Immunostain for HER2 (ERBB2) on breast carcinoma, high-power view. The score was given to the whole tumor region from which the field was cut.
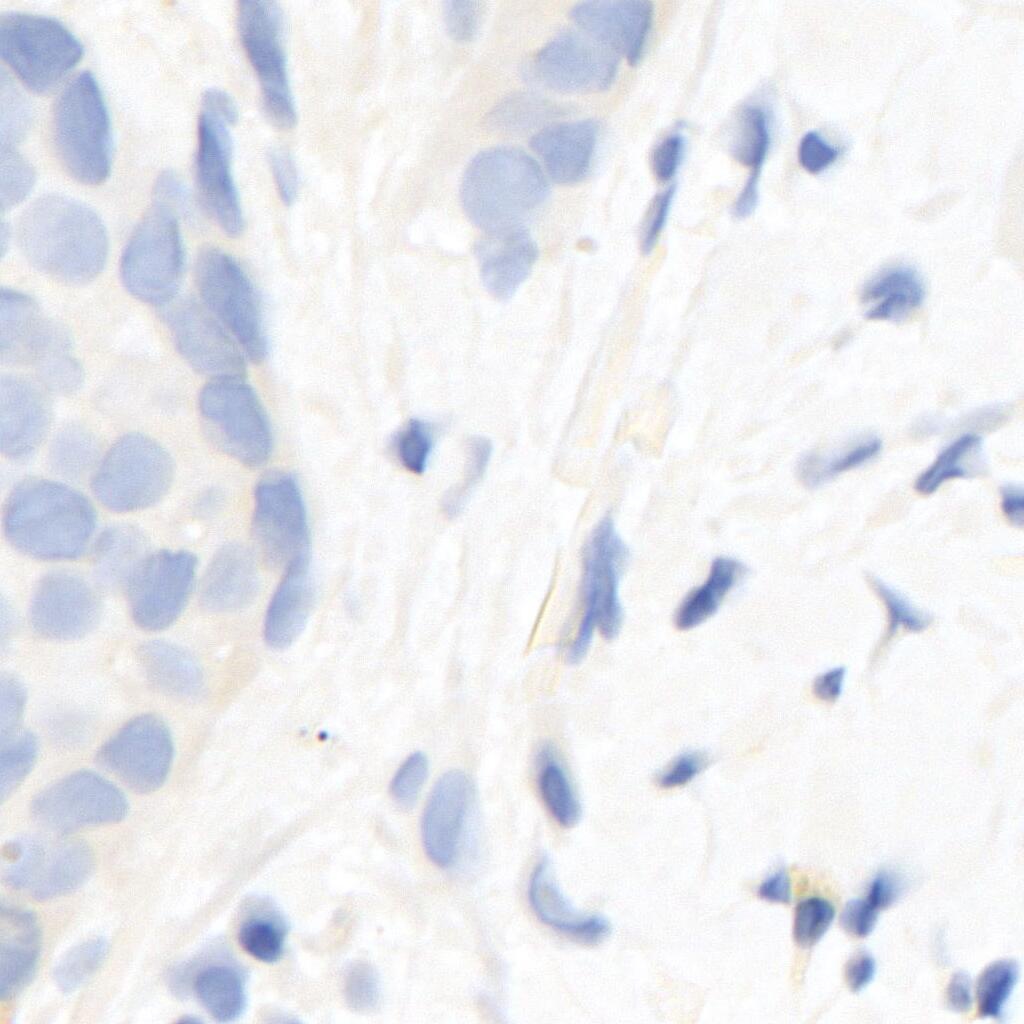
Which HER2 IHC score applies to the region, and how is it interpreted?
Region's HER2 IHC score: 0, negative.